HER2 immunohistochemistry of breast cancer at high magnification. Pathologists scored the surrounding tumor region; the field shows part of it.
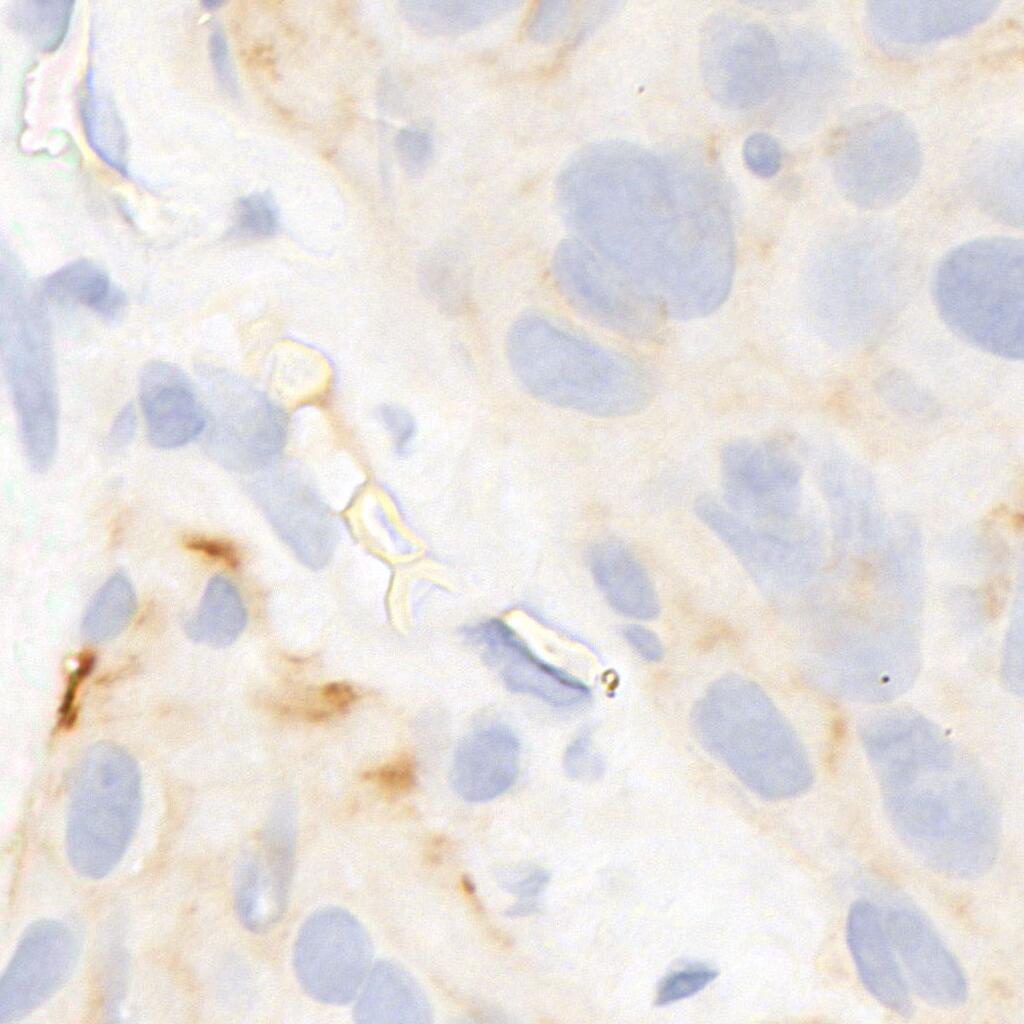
IHC score of the tumor region: 1+, negative. A patient's HER2 score is read over the whole tumor, not one field.